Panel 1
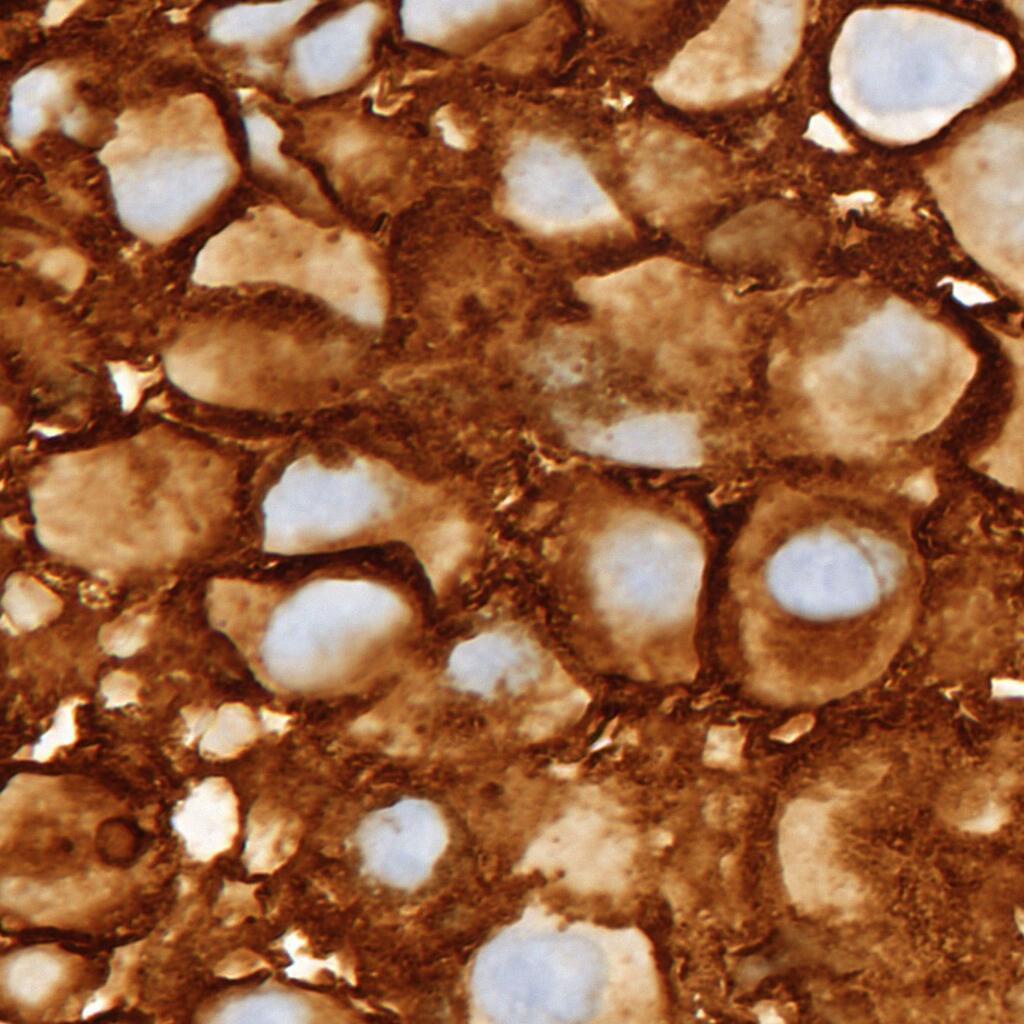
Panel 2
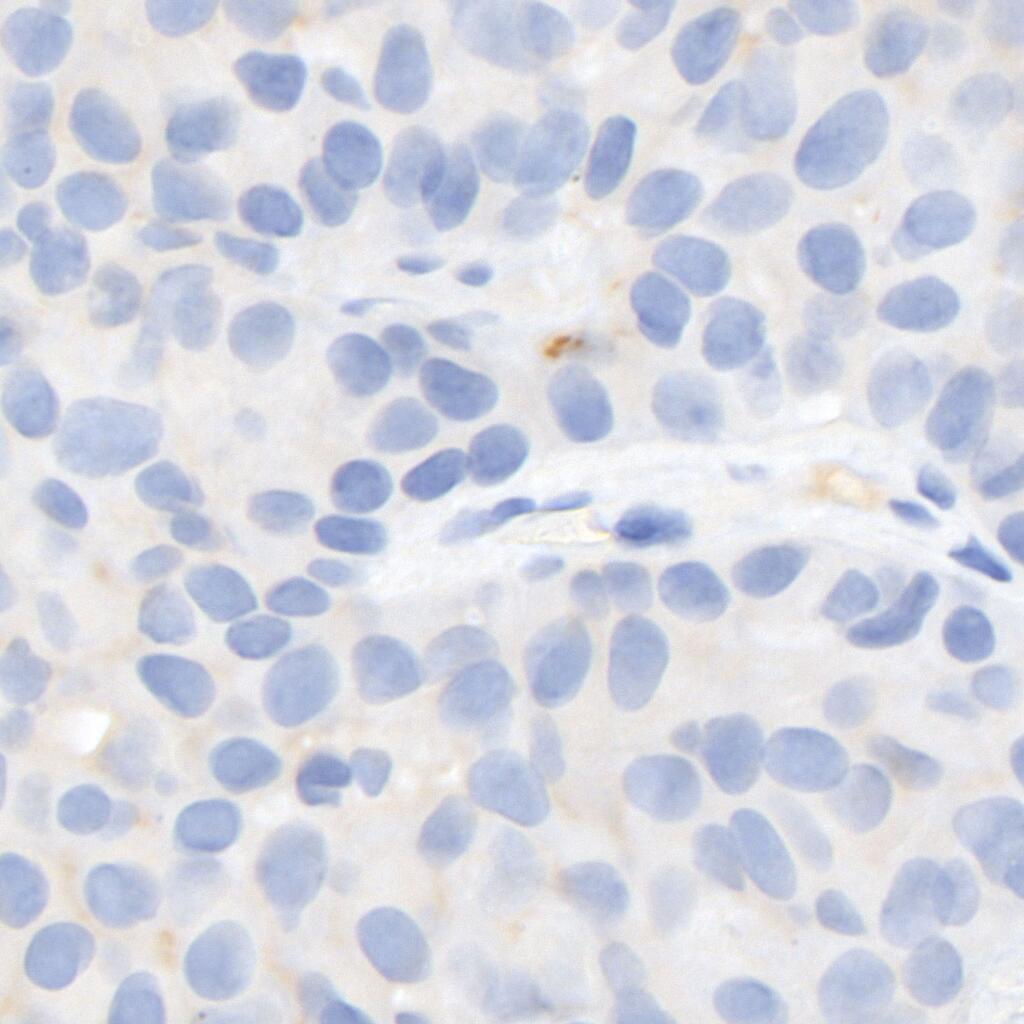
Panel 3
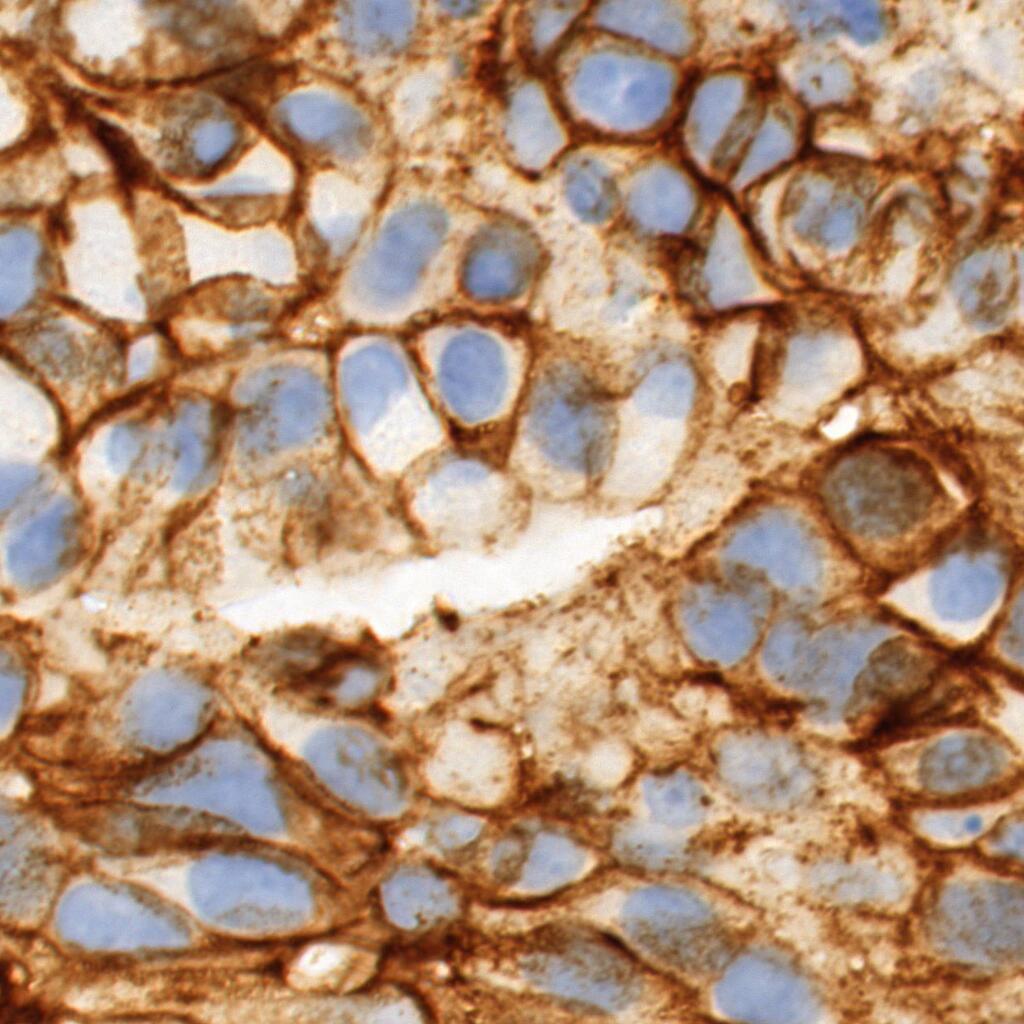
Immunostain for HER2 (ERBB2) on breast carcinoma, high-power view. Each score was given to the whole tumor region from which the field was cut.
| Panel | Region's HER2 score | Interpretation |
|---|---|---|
| 1 | 3+ | positive |
| 2 | 0 | negative |
| 3 | 3+ | positive |